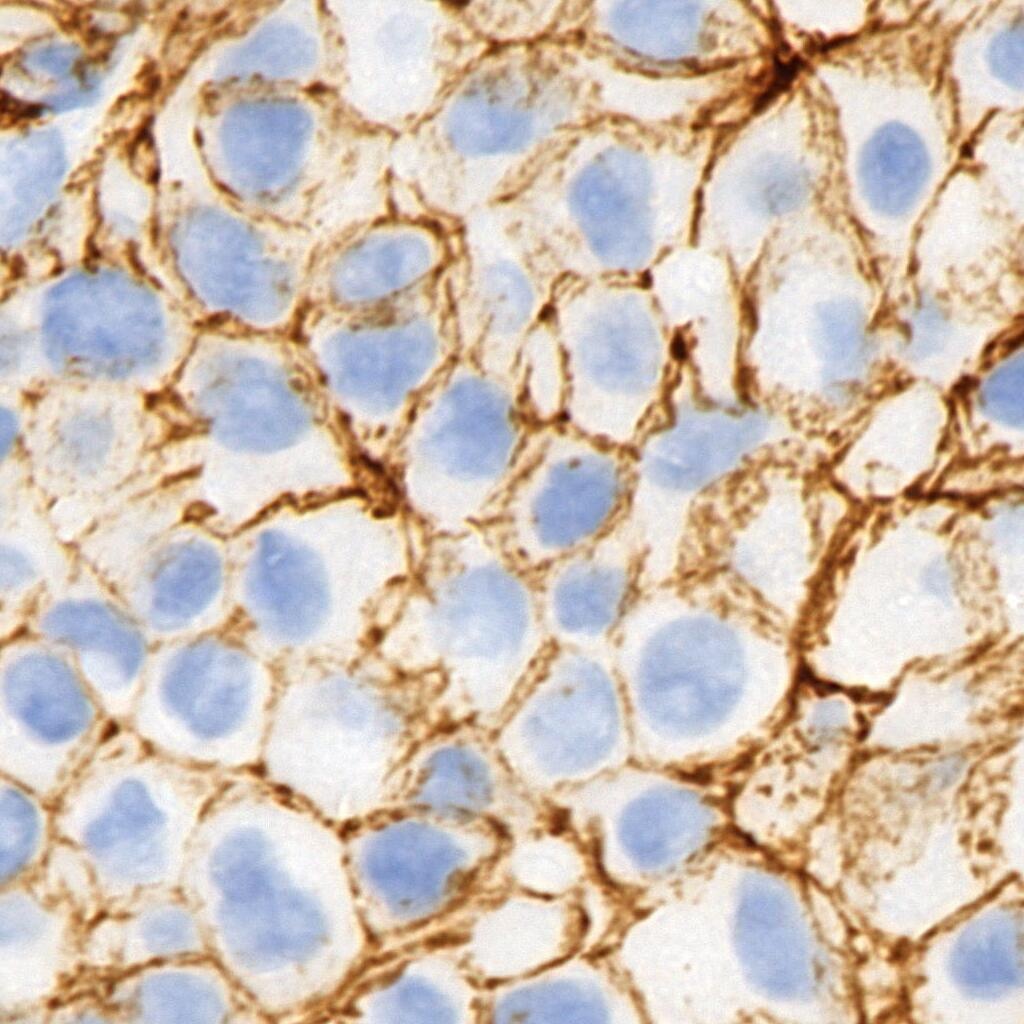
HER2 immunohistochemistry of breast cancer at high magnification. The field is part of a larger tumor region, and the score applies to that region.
IHC score of the tumor region: 2+
Interpretation: equivocal. In situ hybridization is needed.